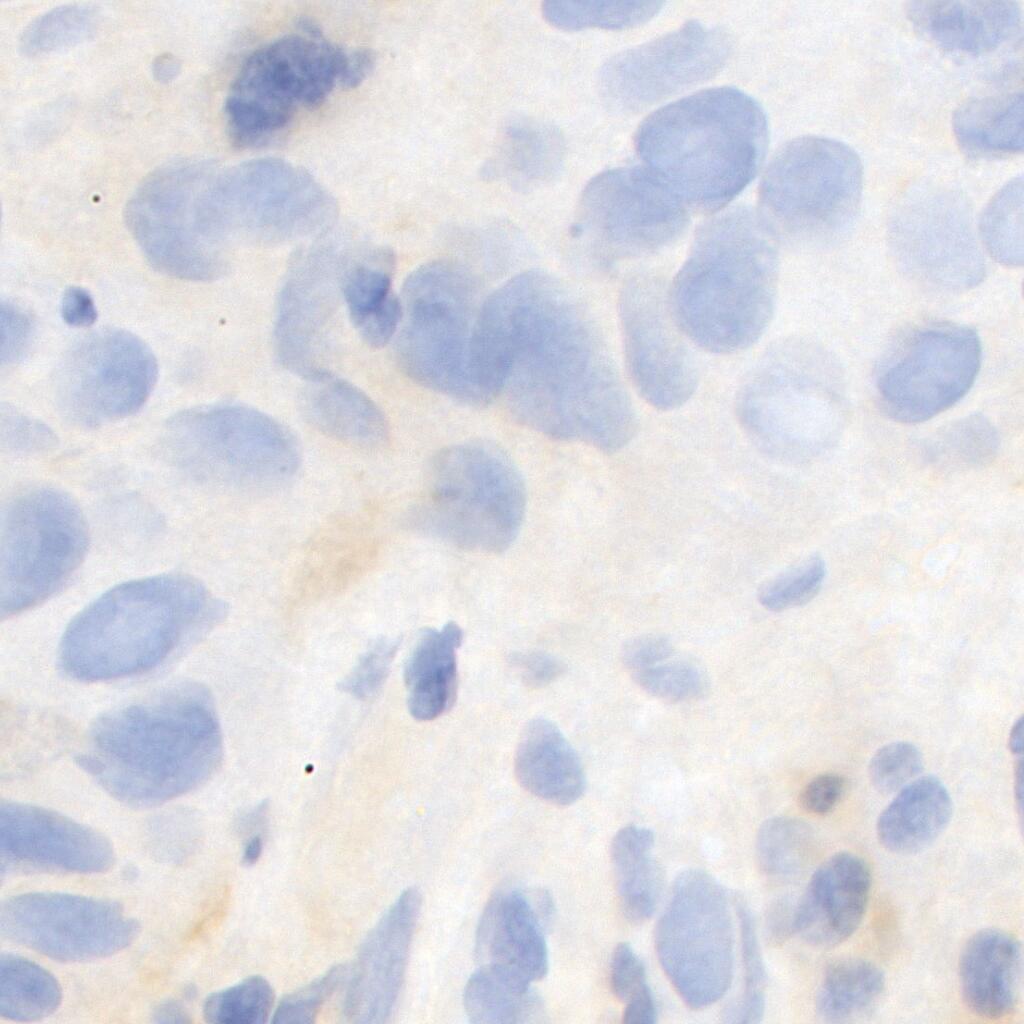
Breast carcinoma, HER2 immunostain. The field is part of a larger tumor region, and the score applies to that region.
{"region_her2_ihc_score": "0", "interpretation": "negative"}